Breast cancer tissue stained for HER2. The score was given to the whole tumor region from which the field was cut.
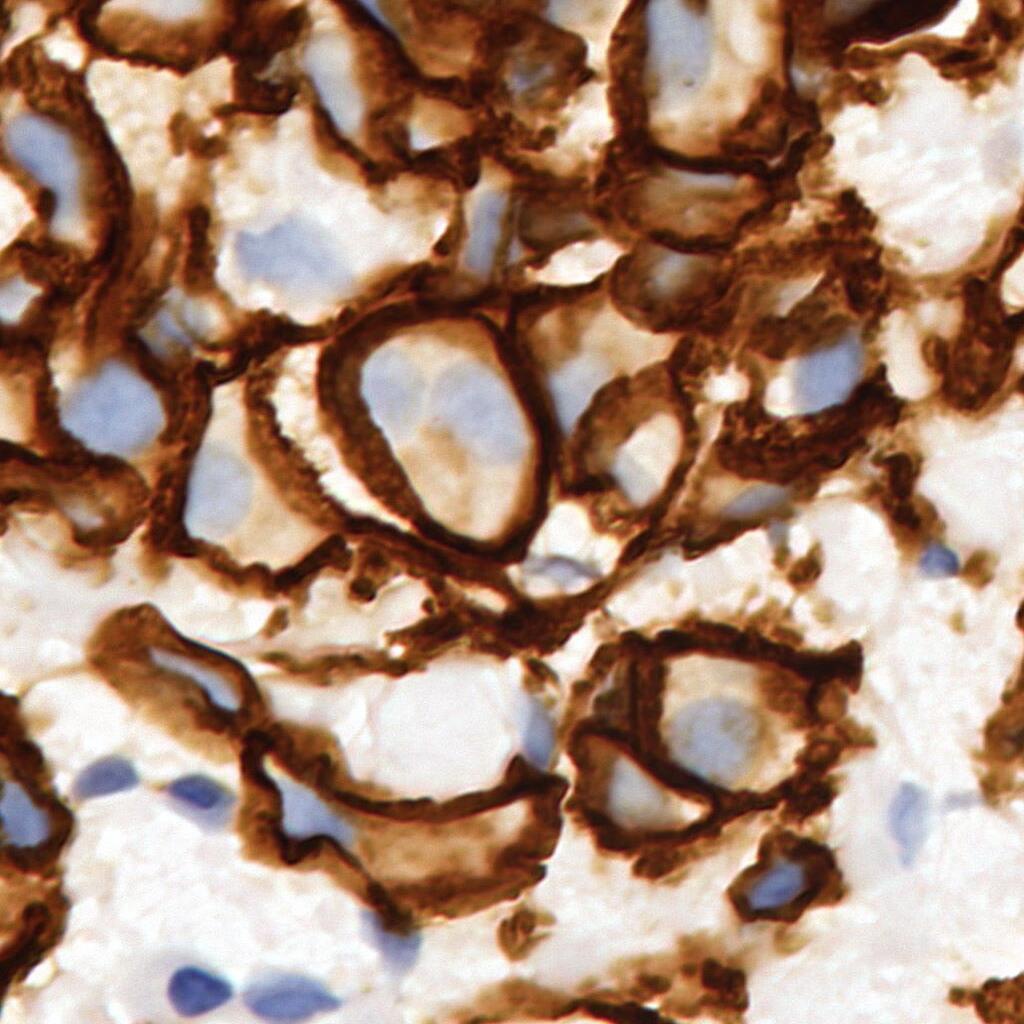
HER2 score of the region: 3+ (positive). A patient's HER2 score is read over the whole tumor, not one field.